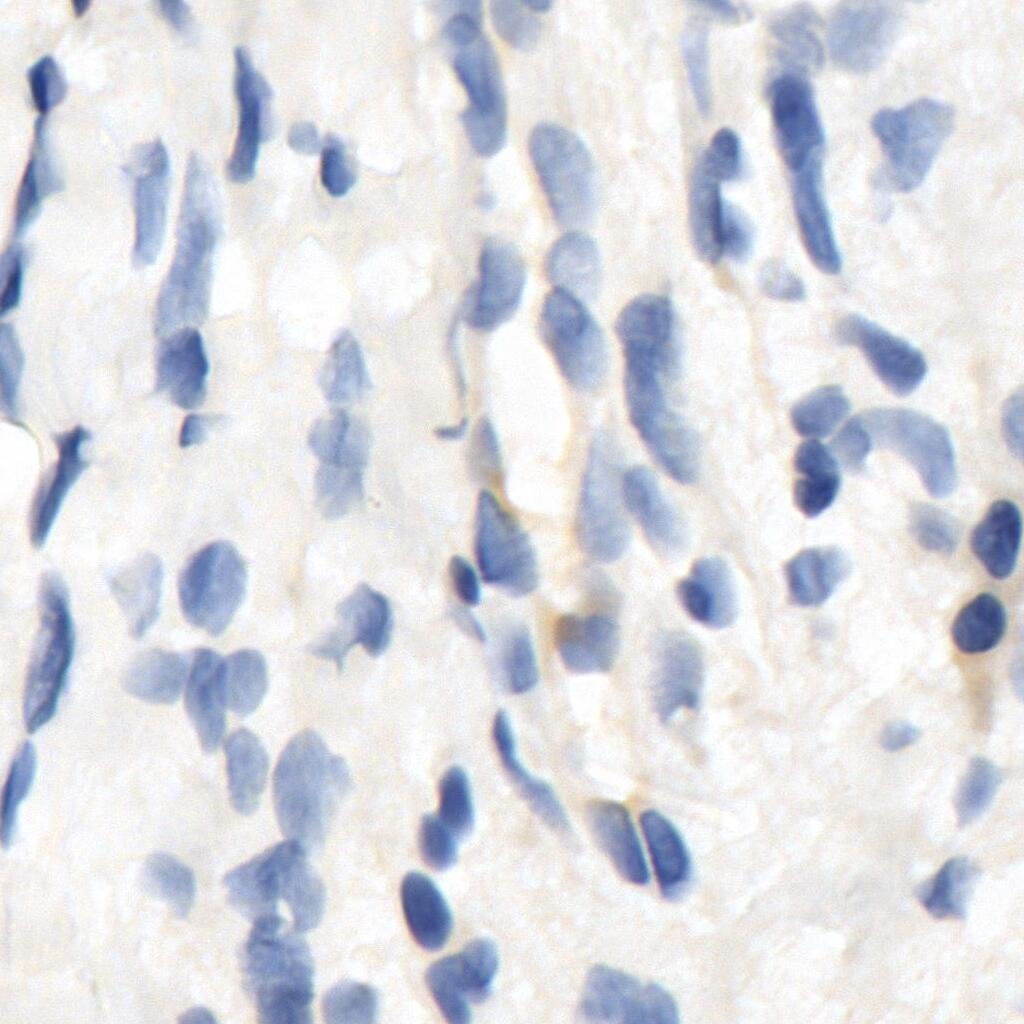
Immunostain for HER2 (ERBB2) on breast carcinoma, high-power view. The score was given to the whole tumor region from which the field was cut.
The region scores 0, which is negative. A patient's HER2 score is read over the whole tumor, not one field.